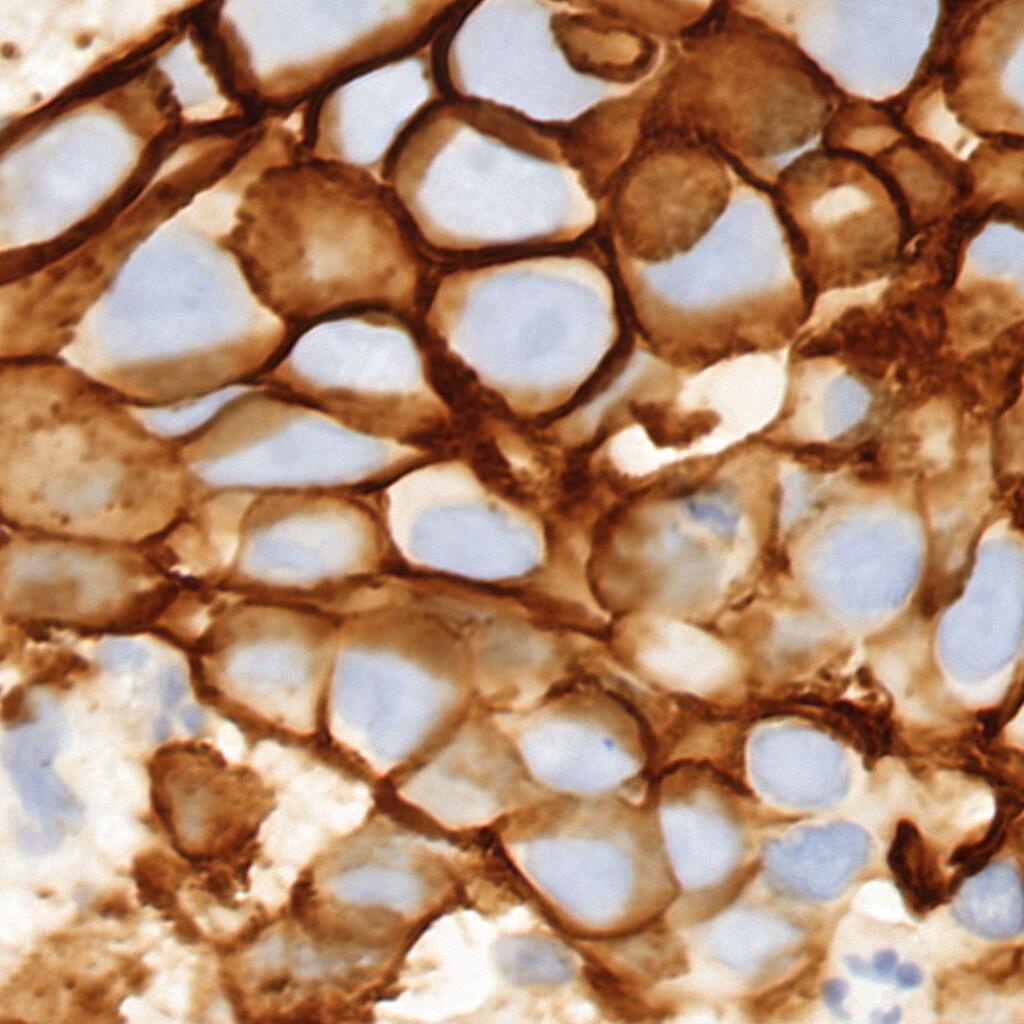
HER2 IHC of a breast tumor.
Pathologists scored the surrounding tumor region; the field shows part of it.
The region scores 3+, a score defined as strong, complete circumferential membrane staining in more than 10% of tumor cells. The result is positive.